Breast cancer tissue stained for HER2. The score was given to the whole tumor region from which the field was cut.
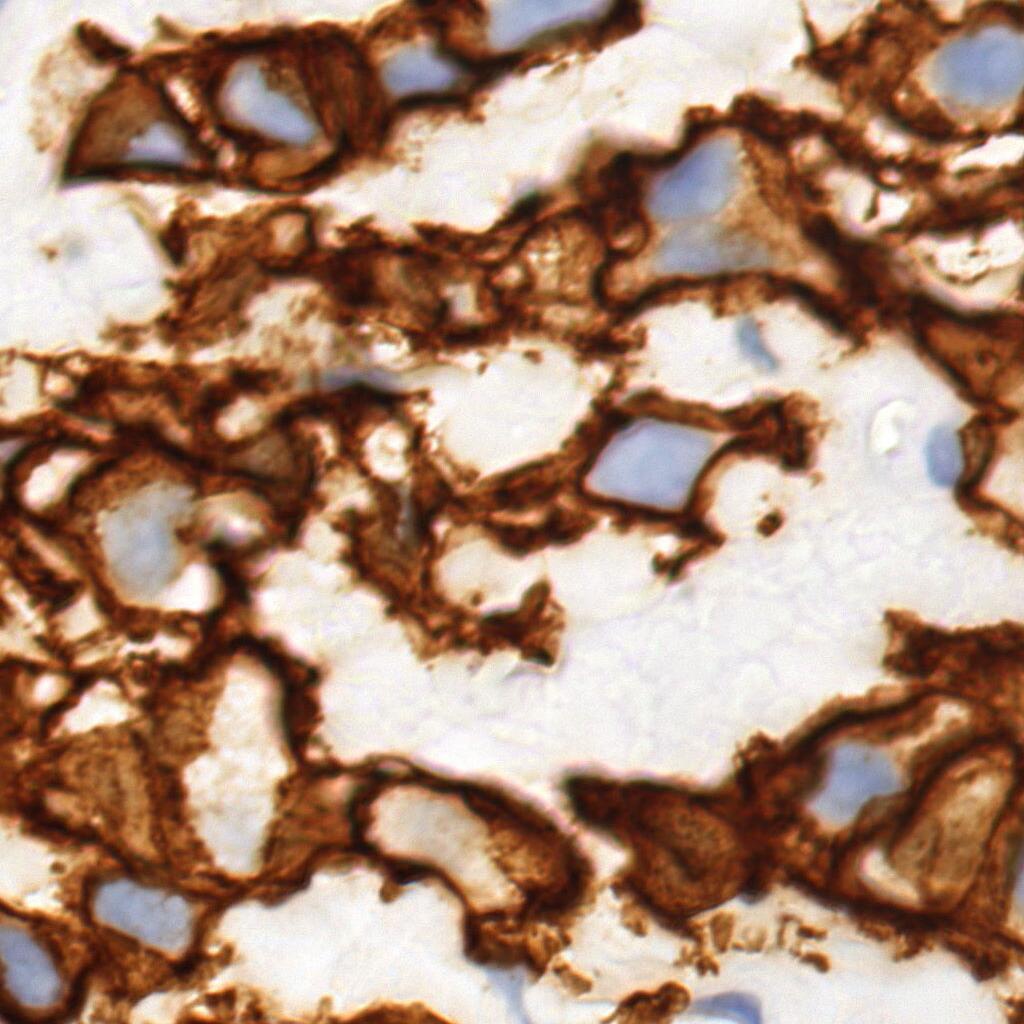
{"region_her2_score": "3+", "interpretation": "positive"}